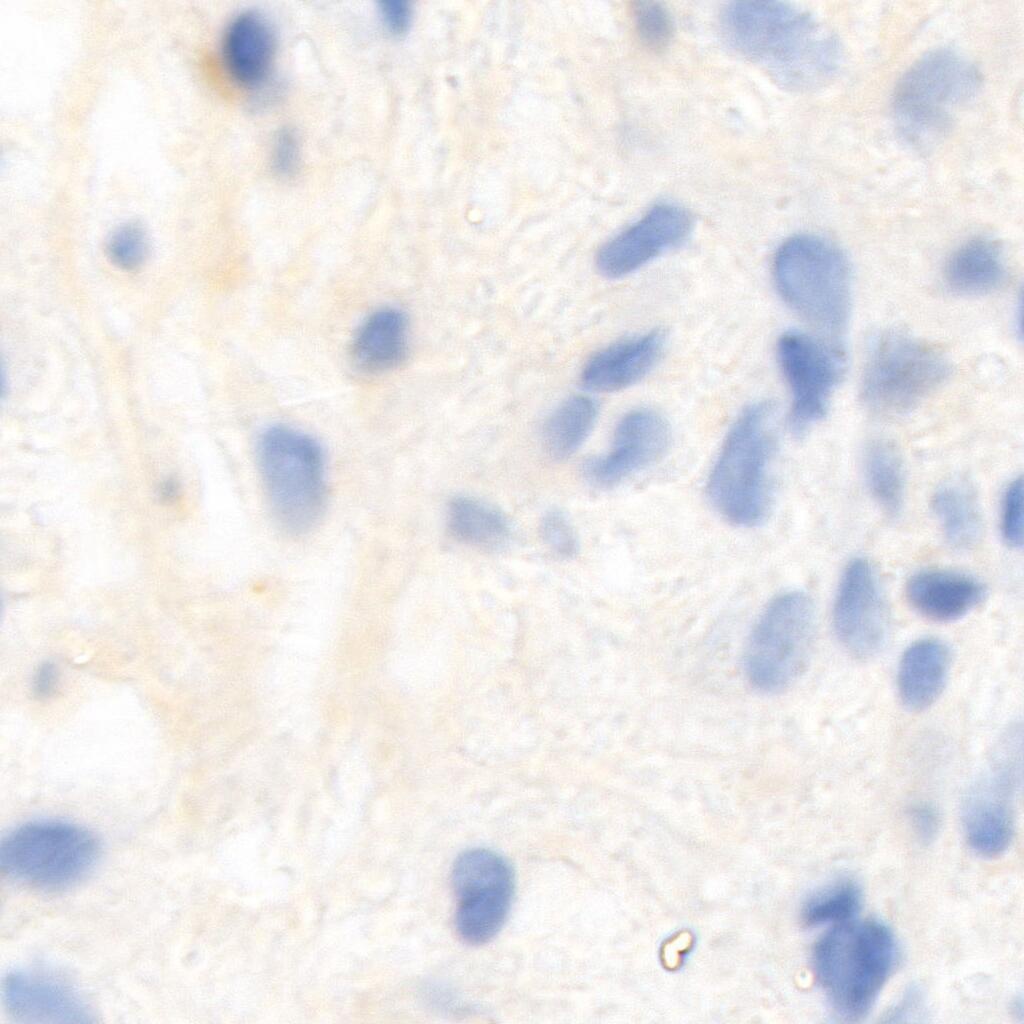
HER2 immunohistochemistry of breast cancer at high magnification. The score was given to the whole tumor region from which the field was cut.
{"region_her2_ihc_score": "0", "interpretation": "negative"}